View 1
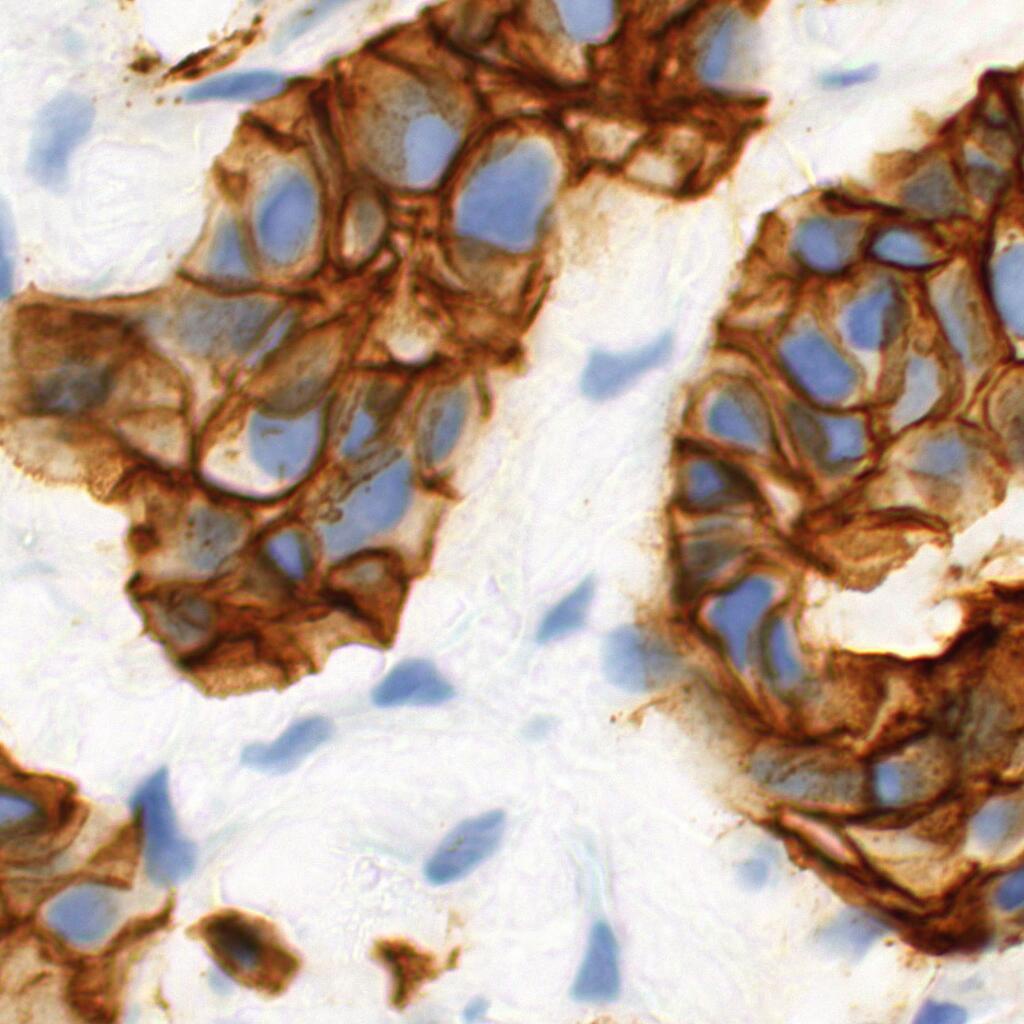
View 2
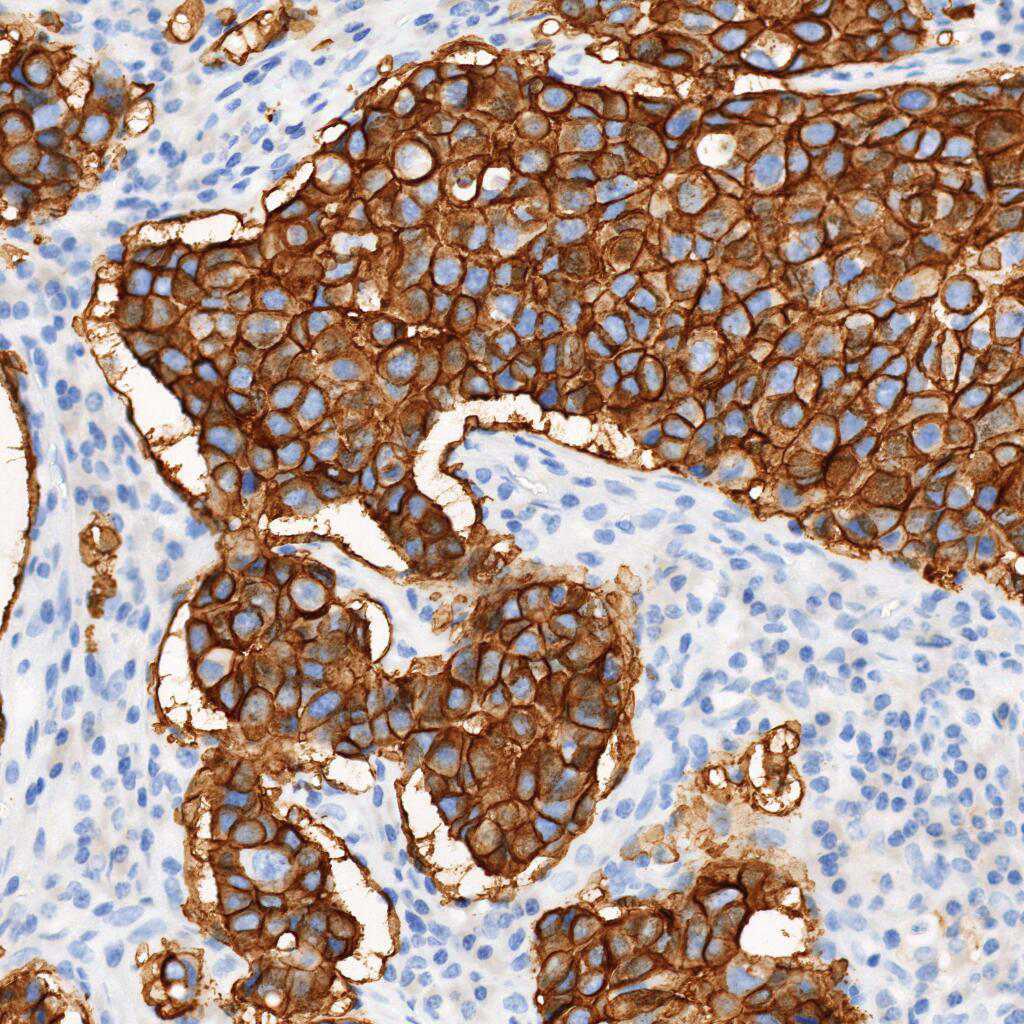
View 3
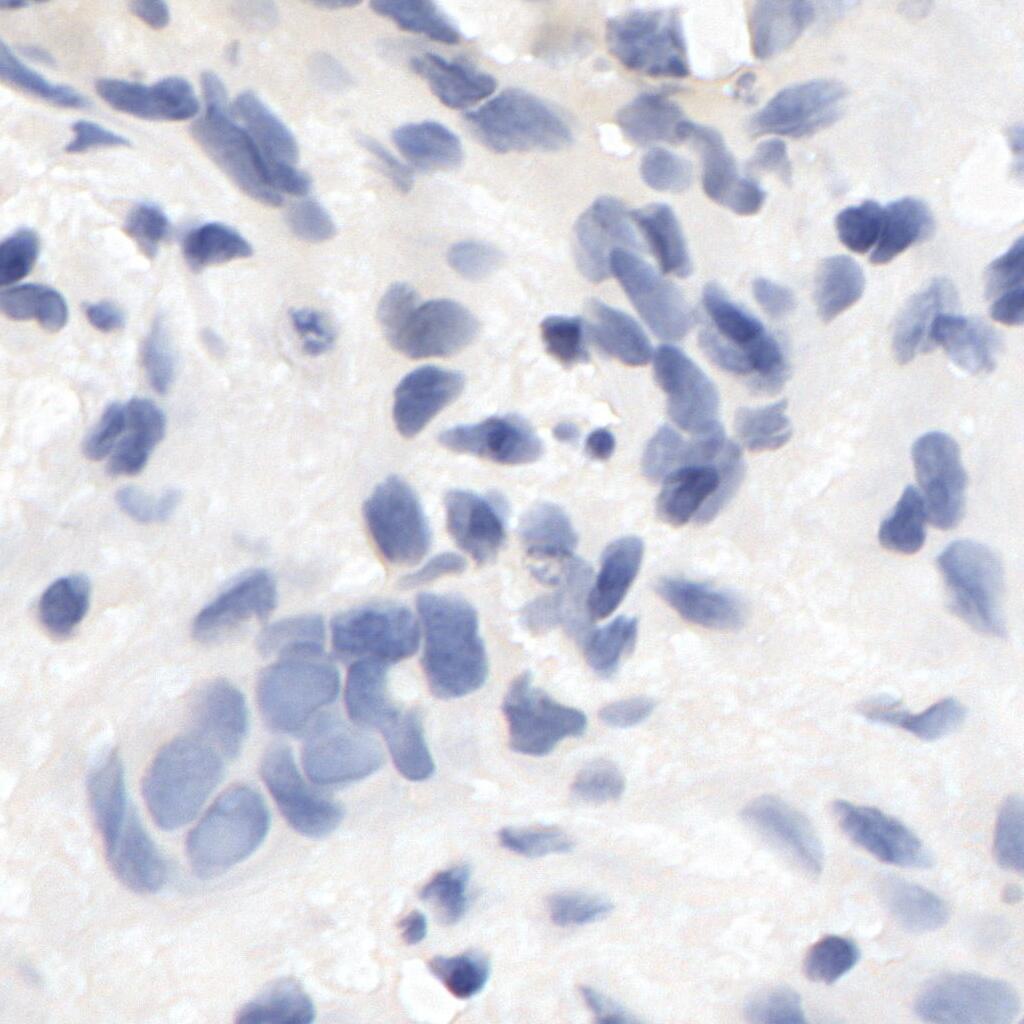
HER2 immunohistochemistry of breast cancer at high magnification.
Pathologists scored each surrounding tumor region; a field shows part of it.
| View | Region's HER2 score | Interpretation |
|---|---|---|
| 1 | 3+ | positive |
| 2 | 3+ | positive |
| 3 | 0 | negative |